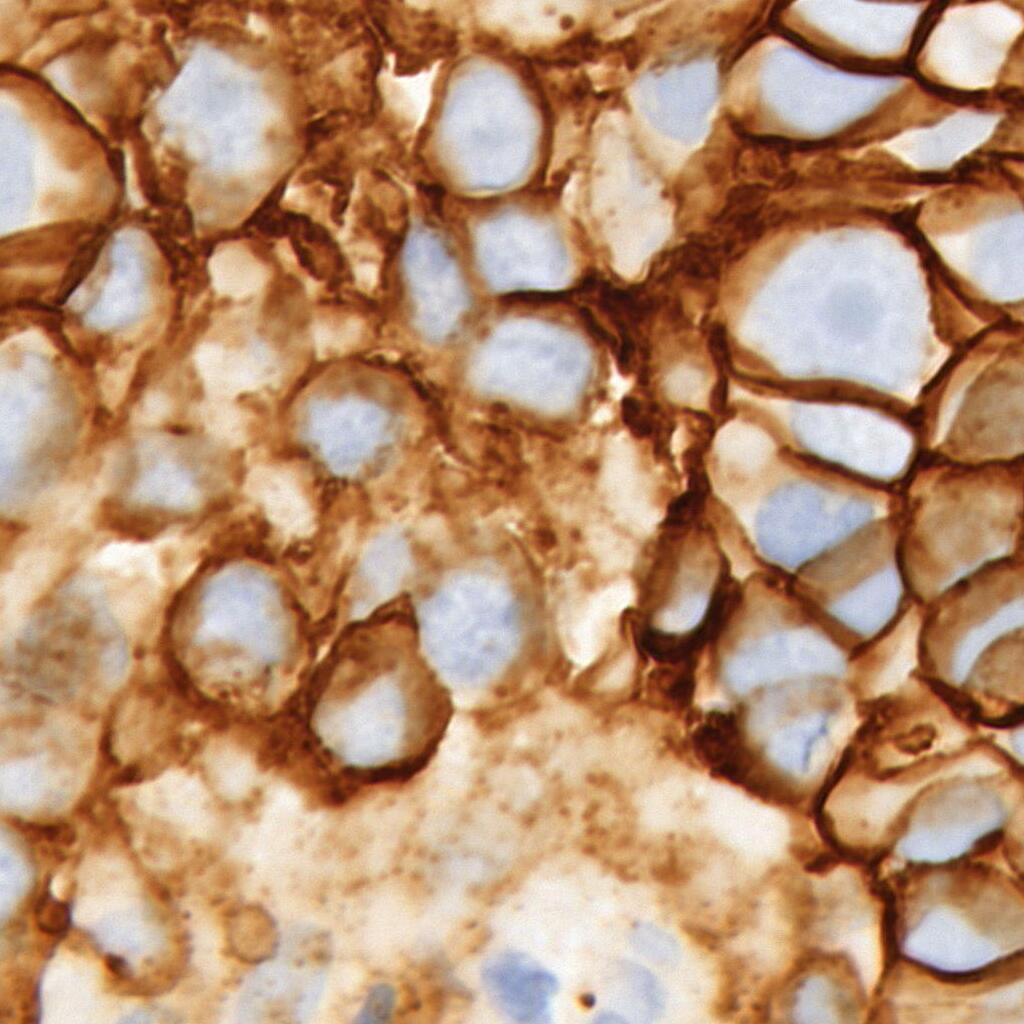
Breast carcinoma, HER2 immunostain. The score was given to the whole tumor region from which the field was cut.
Region's HER2 IHC score: 3+
Interpretation: positive